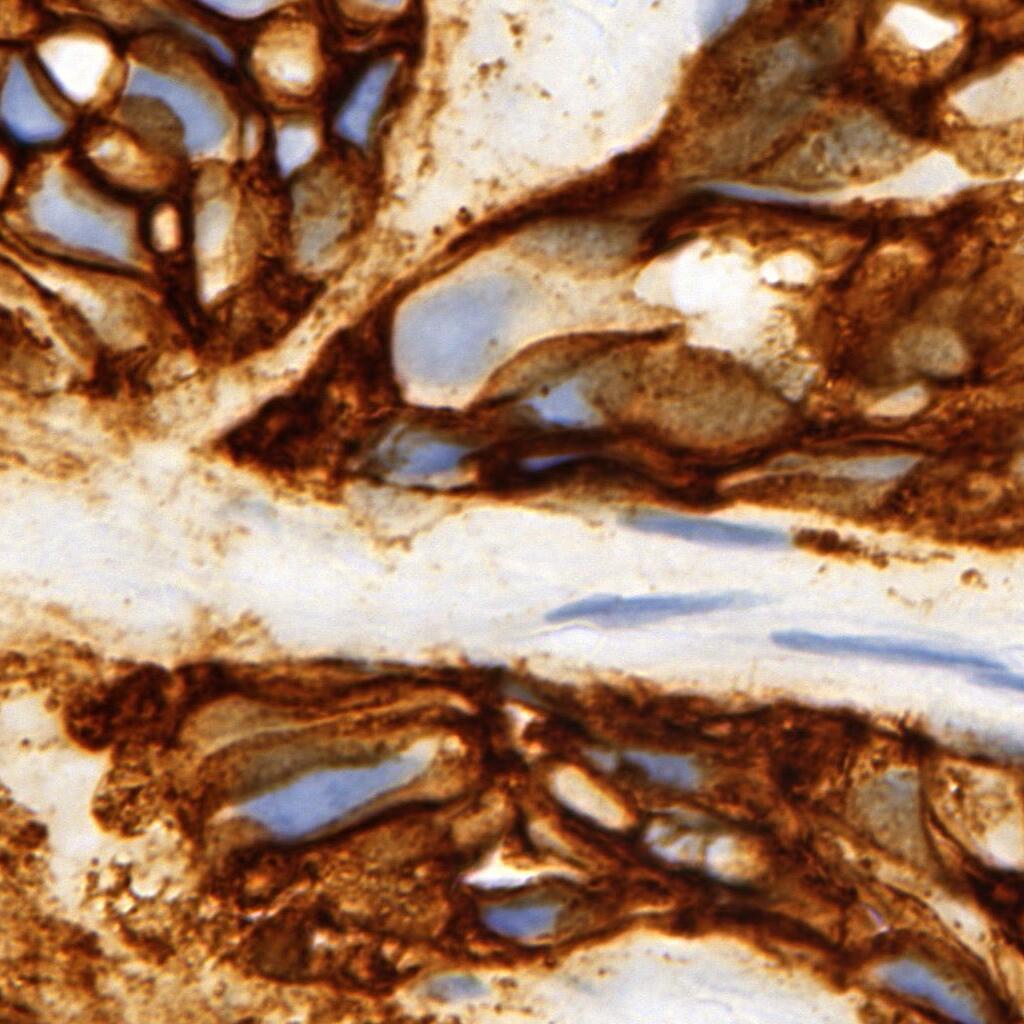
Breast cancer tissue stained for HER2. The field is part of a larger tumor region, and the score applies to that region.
The region scores 3+, which is positive.